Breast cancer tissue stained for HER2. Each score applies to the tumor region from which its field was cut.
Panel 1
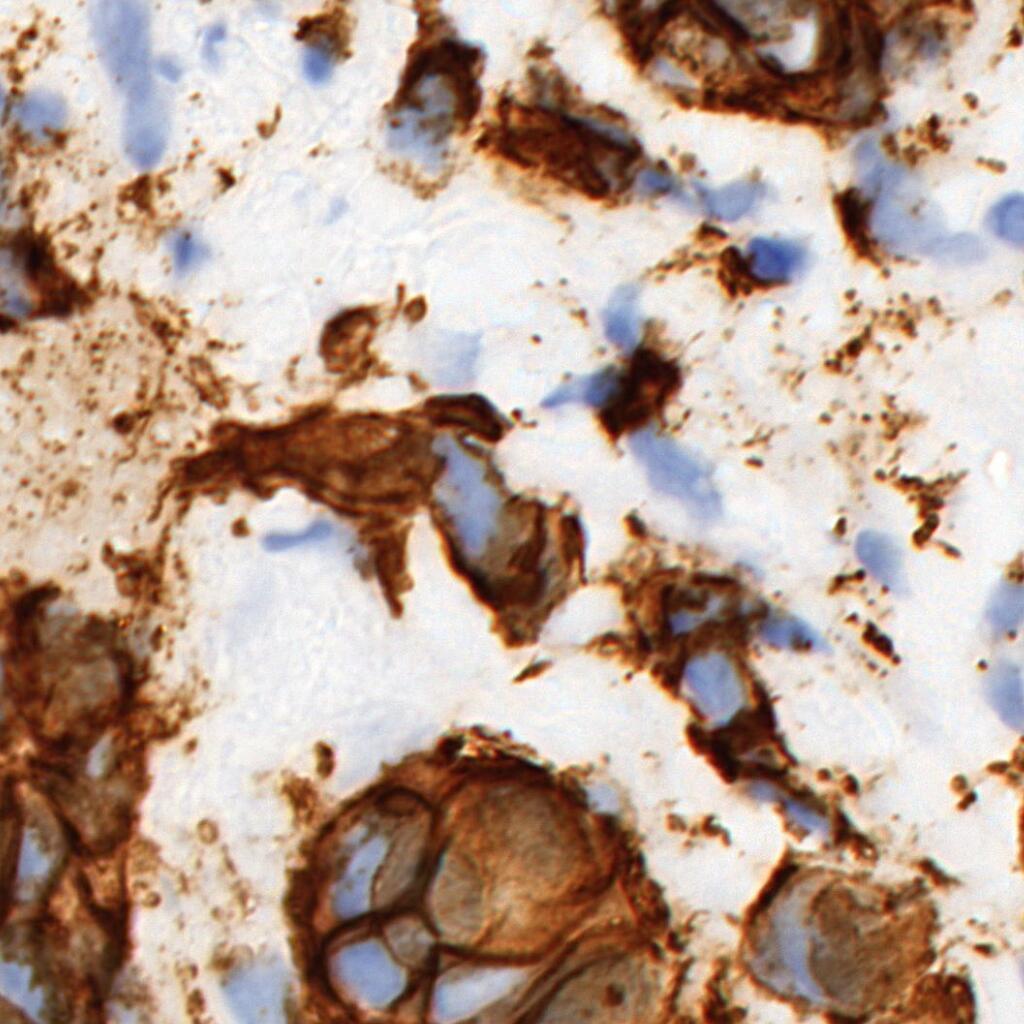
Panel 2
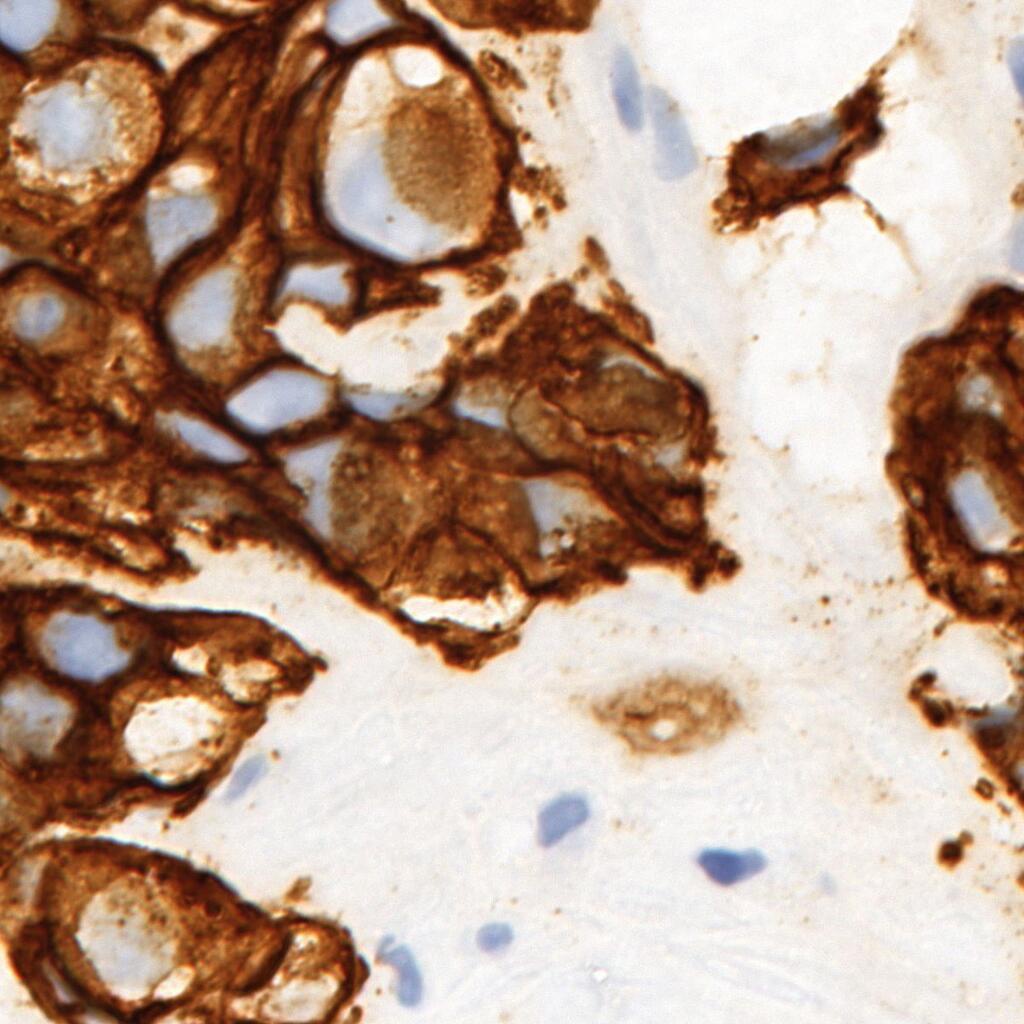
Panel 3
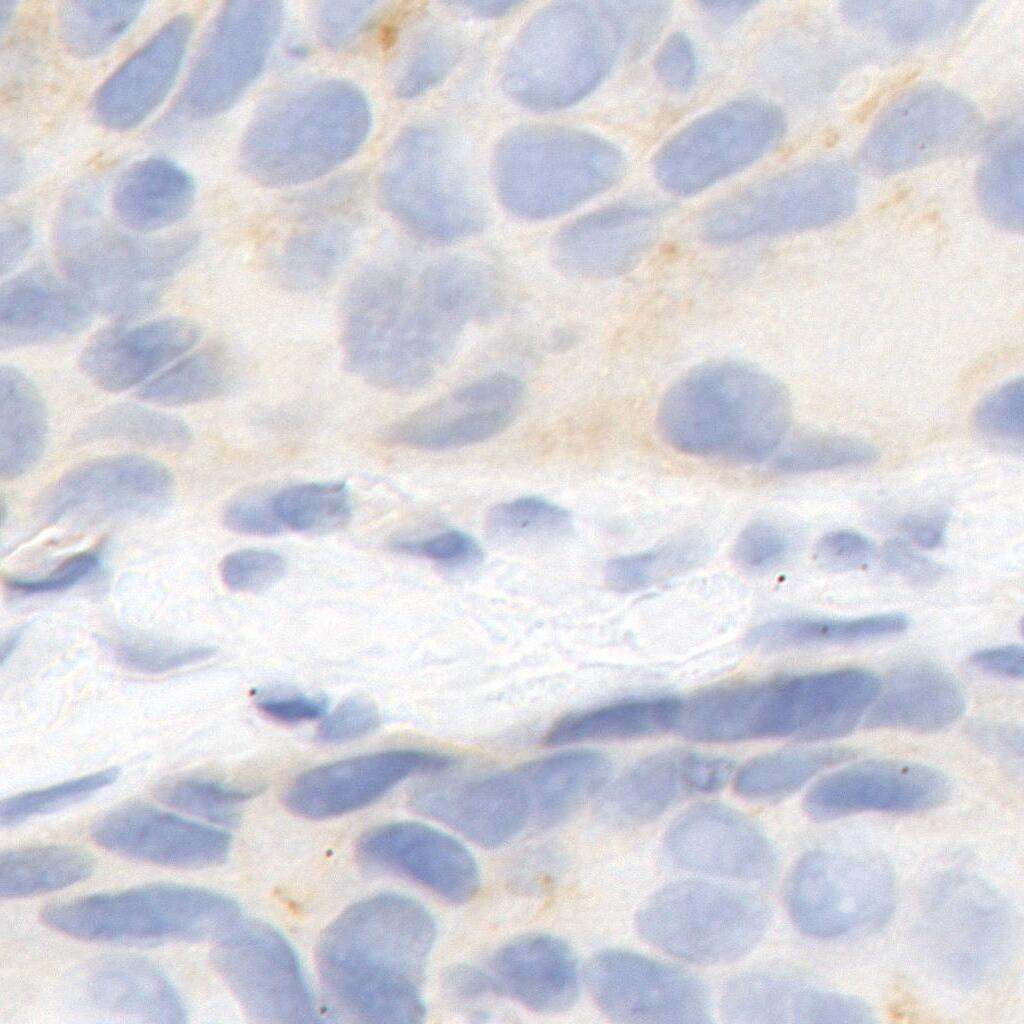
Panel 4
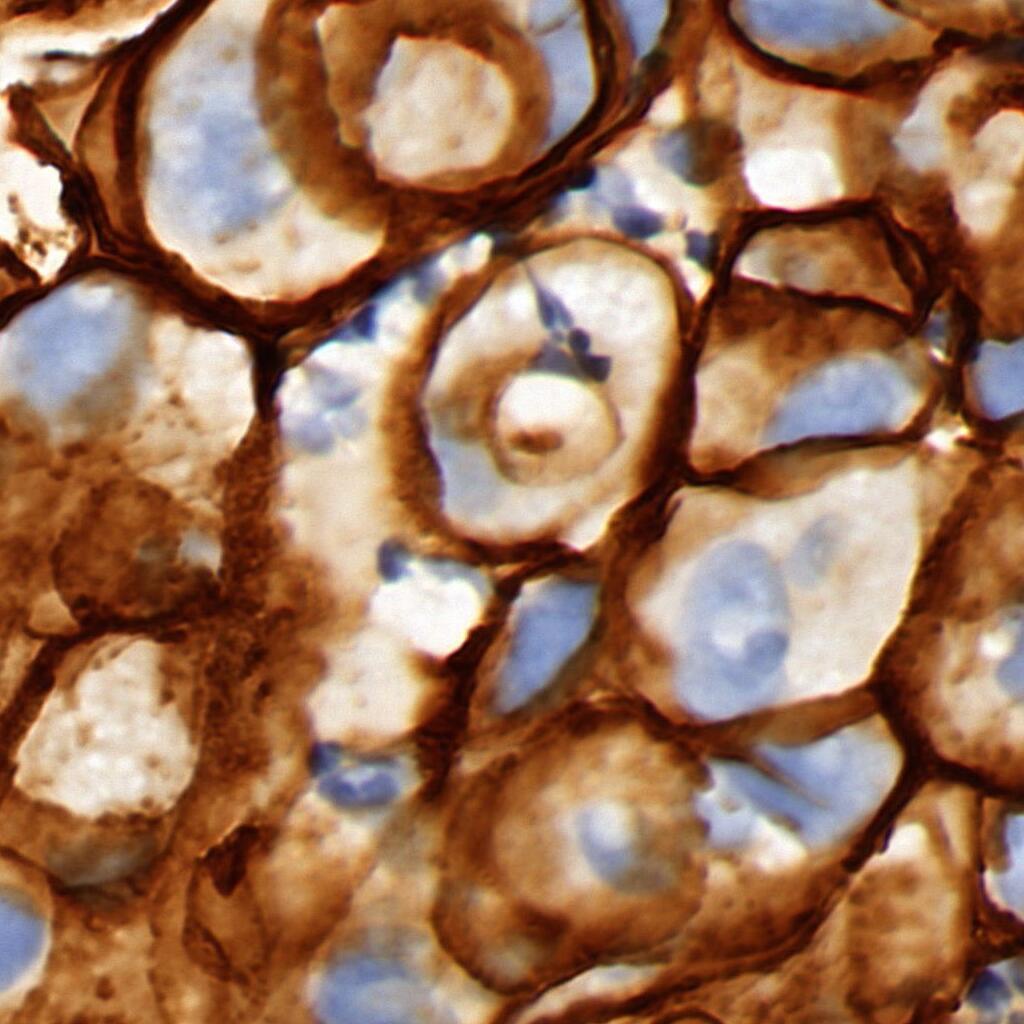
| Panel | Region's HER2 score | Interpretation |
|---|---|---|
| 1 | 3+ | positive |
| 2 | 3+ | positive |
| 3 | 0 | negative |
| 4 | 3+ | positive |